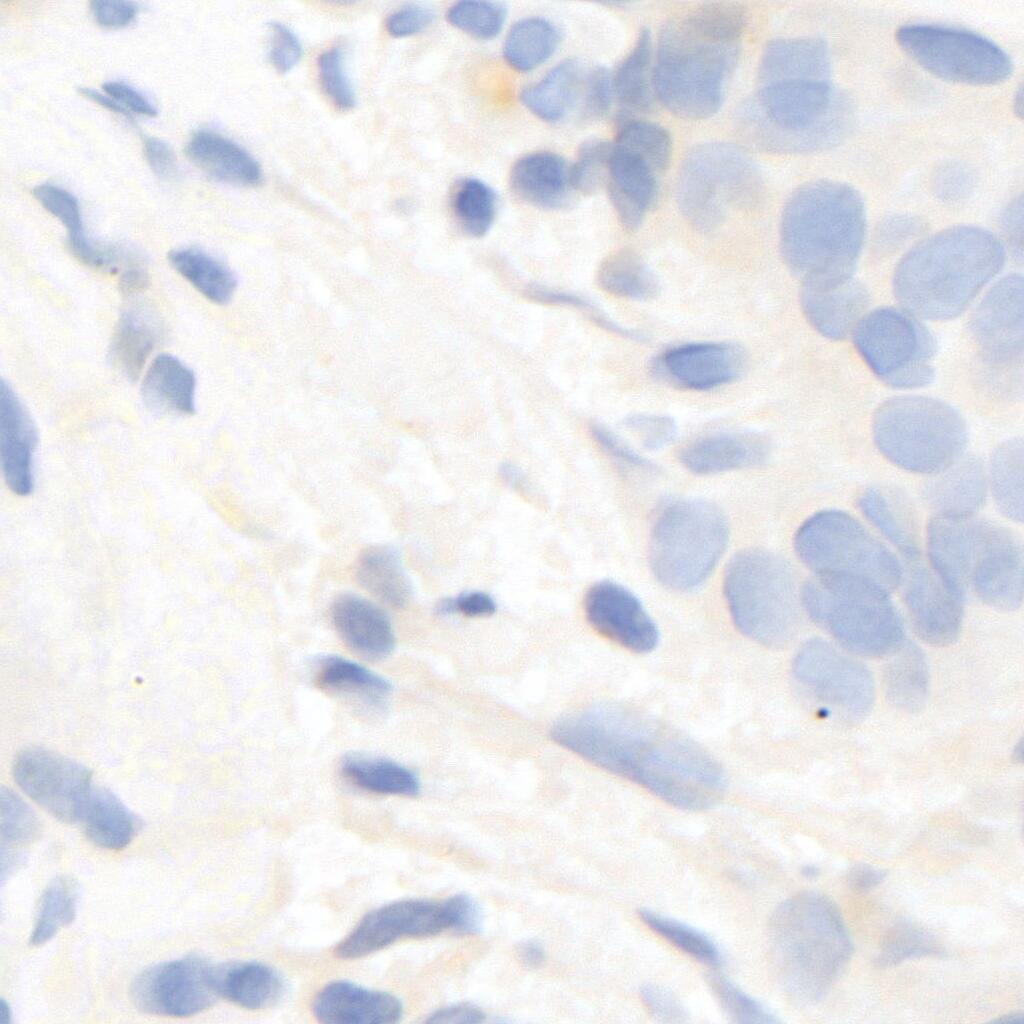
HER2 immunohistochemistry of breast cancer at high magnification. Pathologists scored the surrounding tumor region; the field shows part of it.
The region is negative for HER2 by immunohistochemistry (score 0).